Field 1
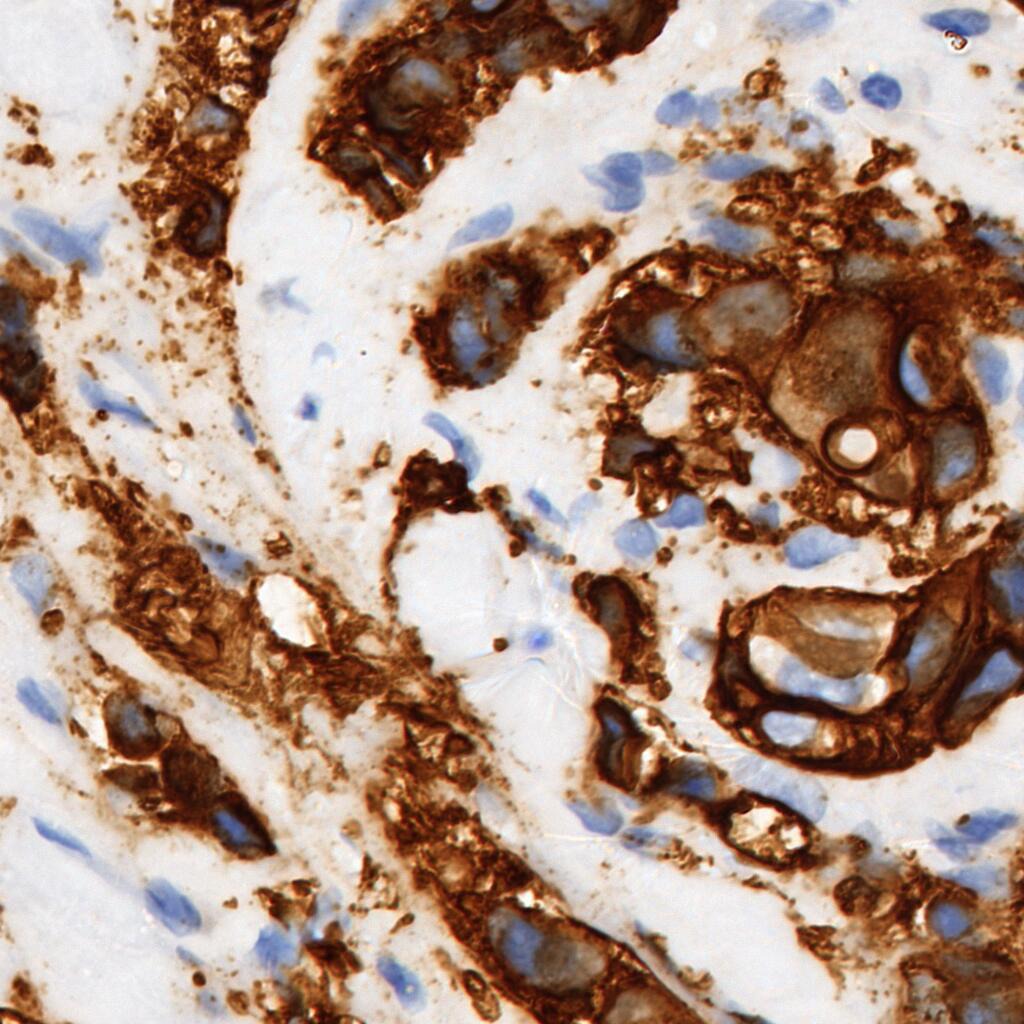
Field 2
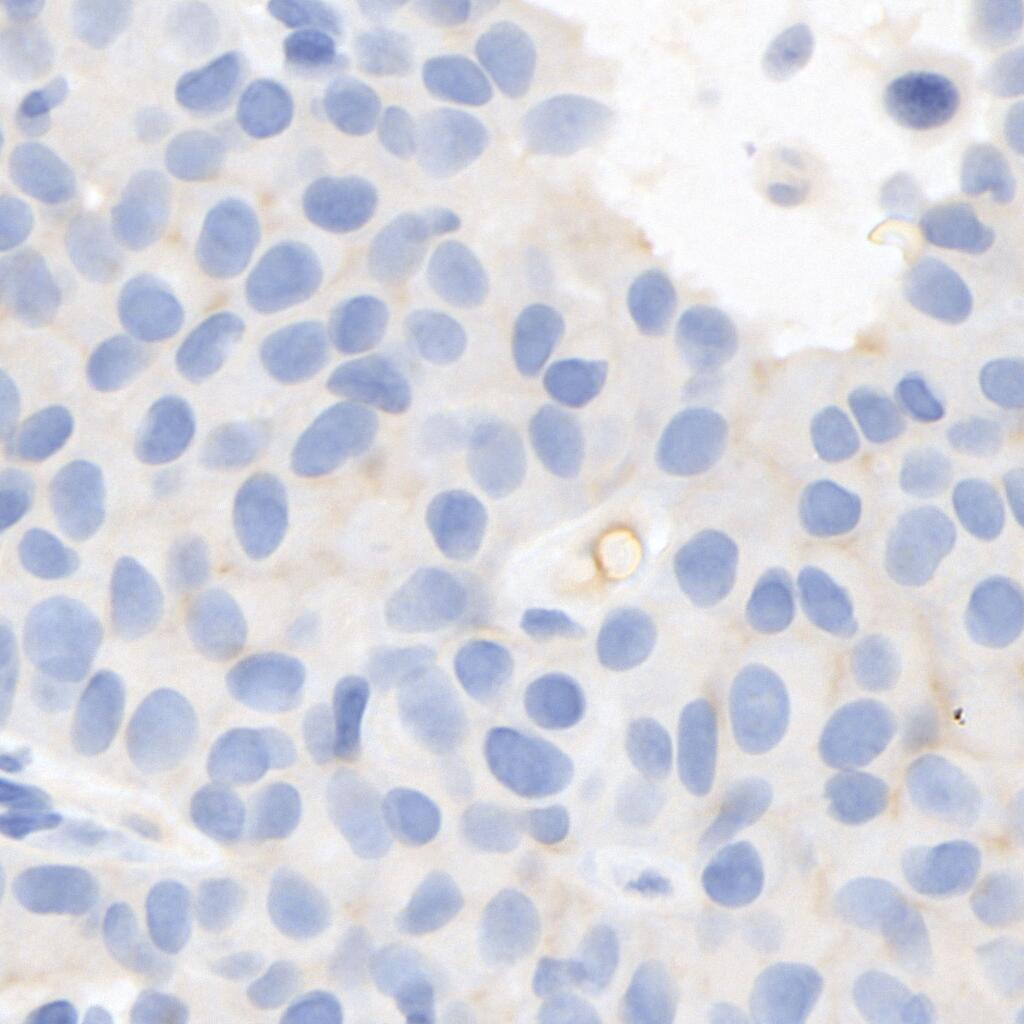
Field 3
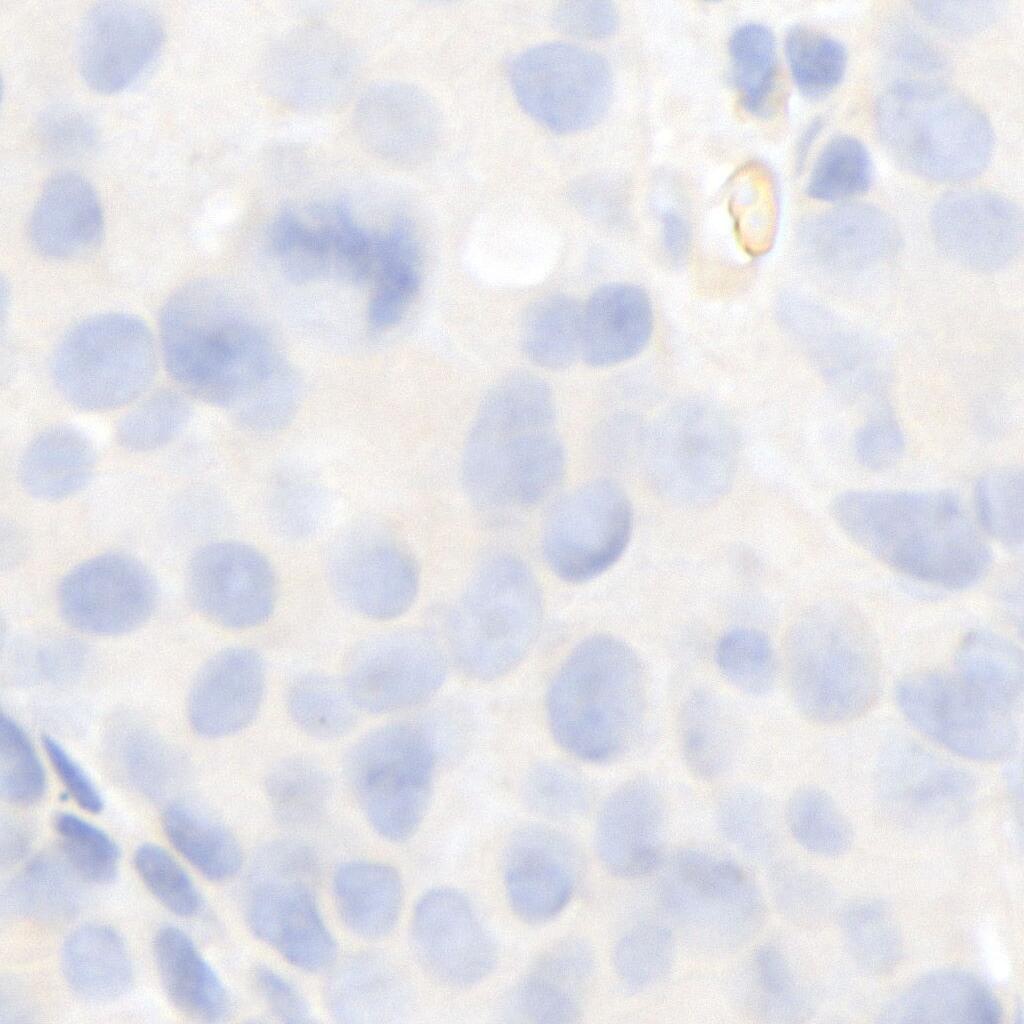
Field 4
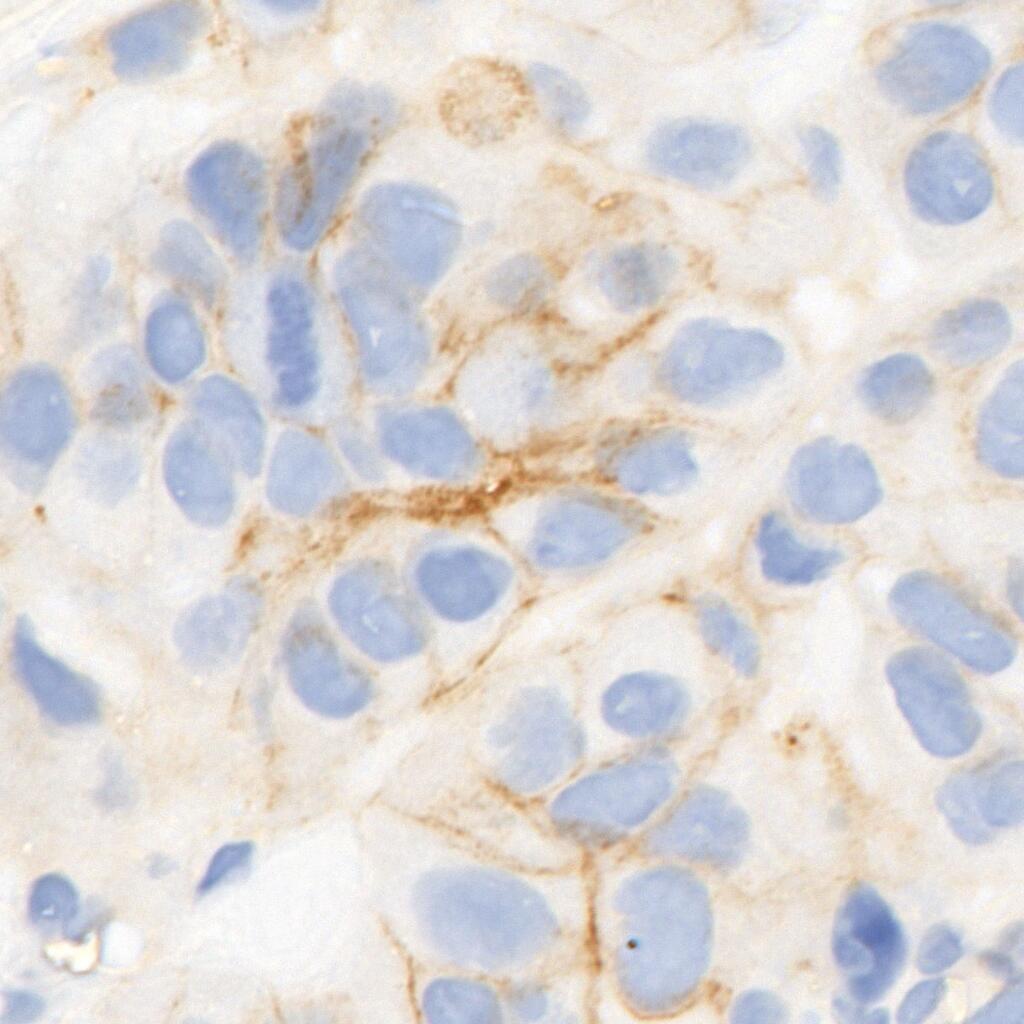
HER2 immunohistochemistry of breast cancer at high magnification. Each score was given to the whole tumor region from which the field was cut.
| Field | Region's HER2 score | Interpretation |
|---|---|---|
| 1 | 3+ | positive |
| 2 | 0 | negative |
| 3 | 0 | negative |
| 4 | 1+ | negative |